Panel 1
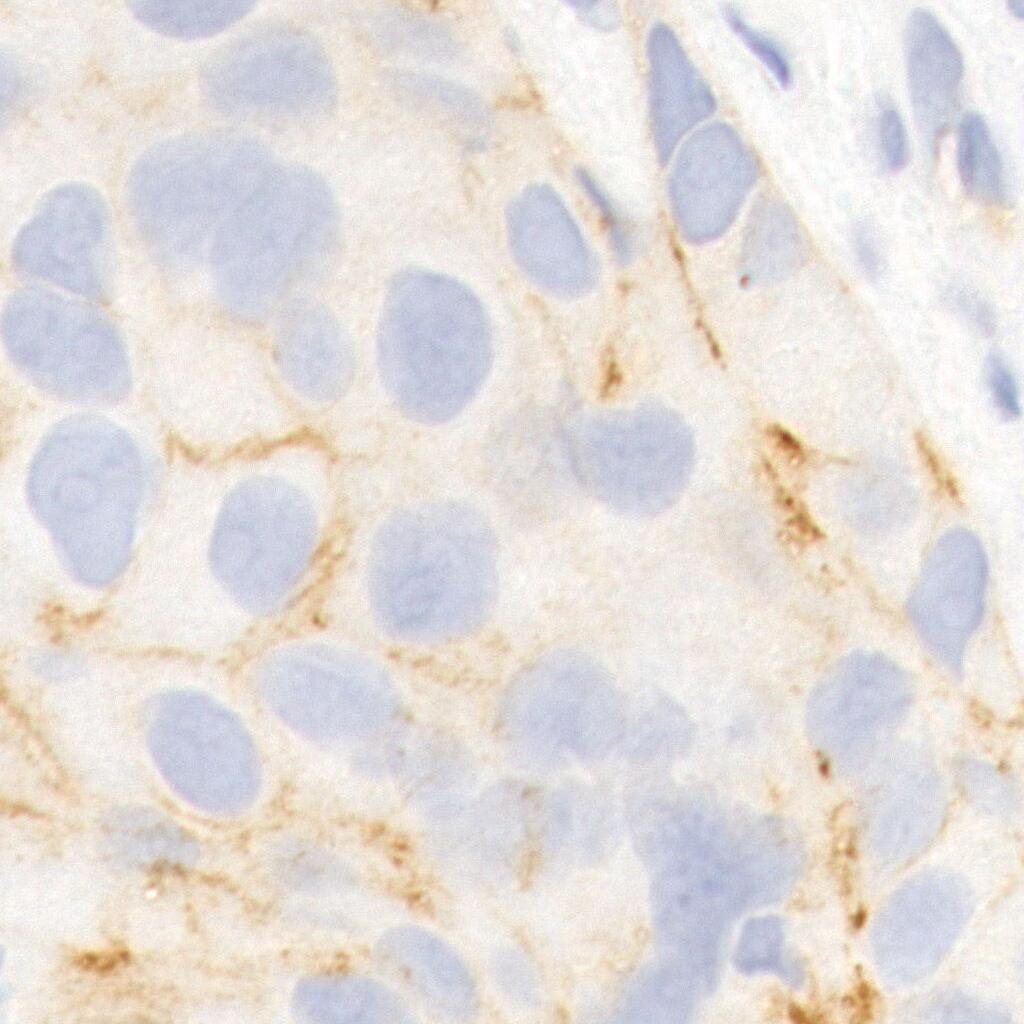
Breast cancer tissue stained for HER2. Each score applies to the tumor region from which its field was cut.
The region scores 1+, which is negative. One field does not decide a patient's score, which is read over all tumor cells in the specimen.
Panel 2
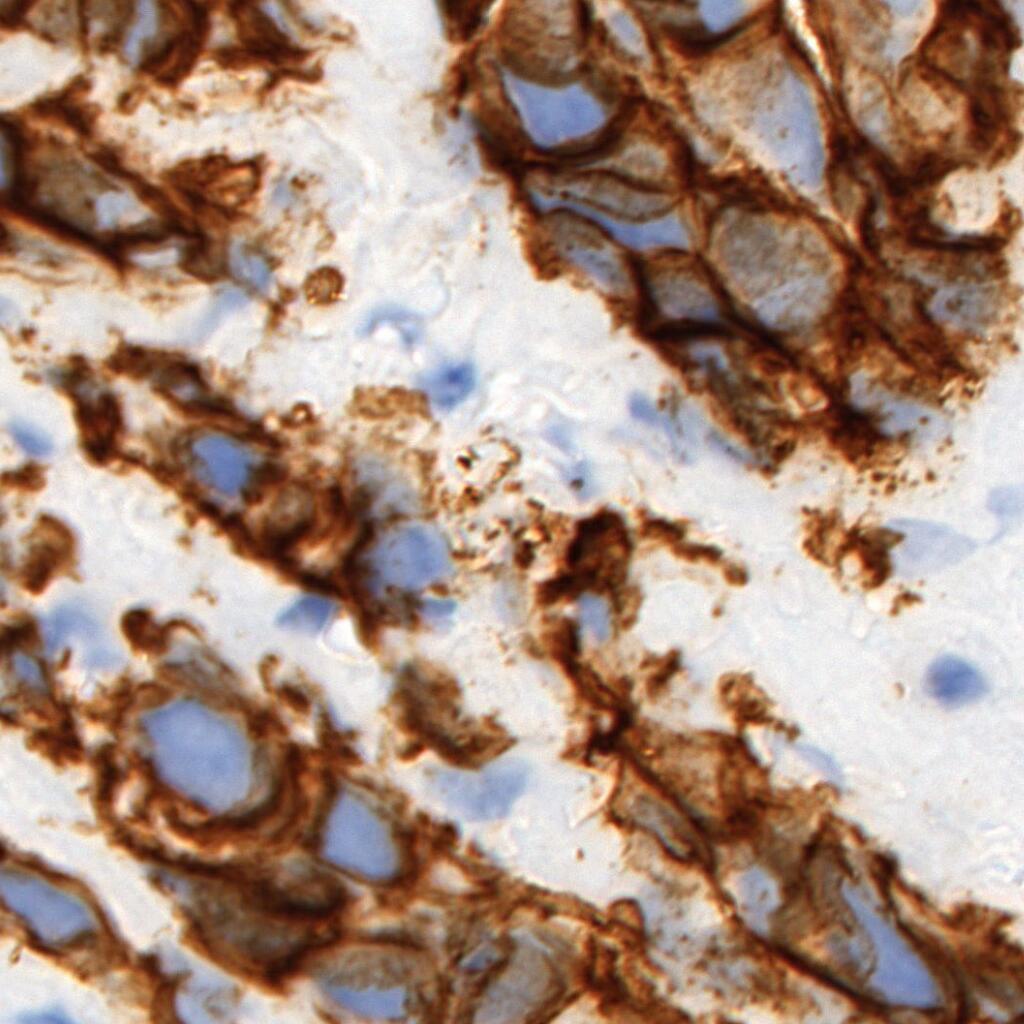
The region scores 3+, which is positive.
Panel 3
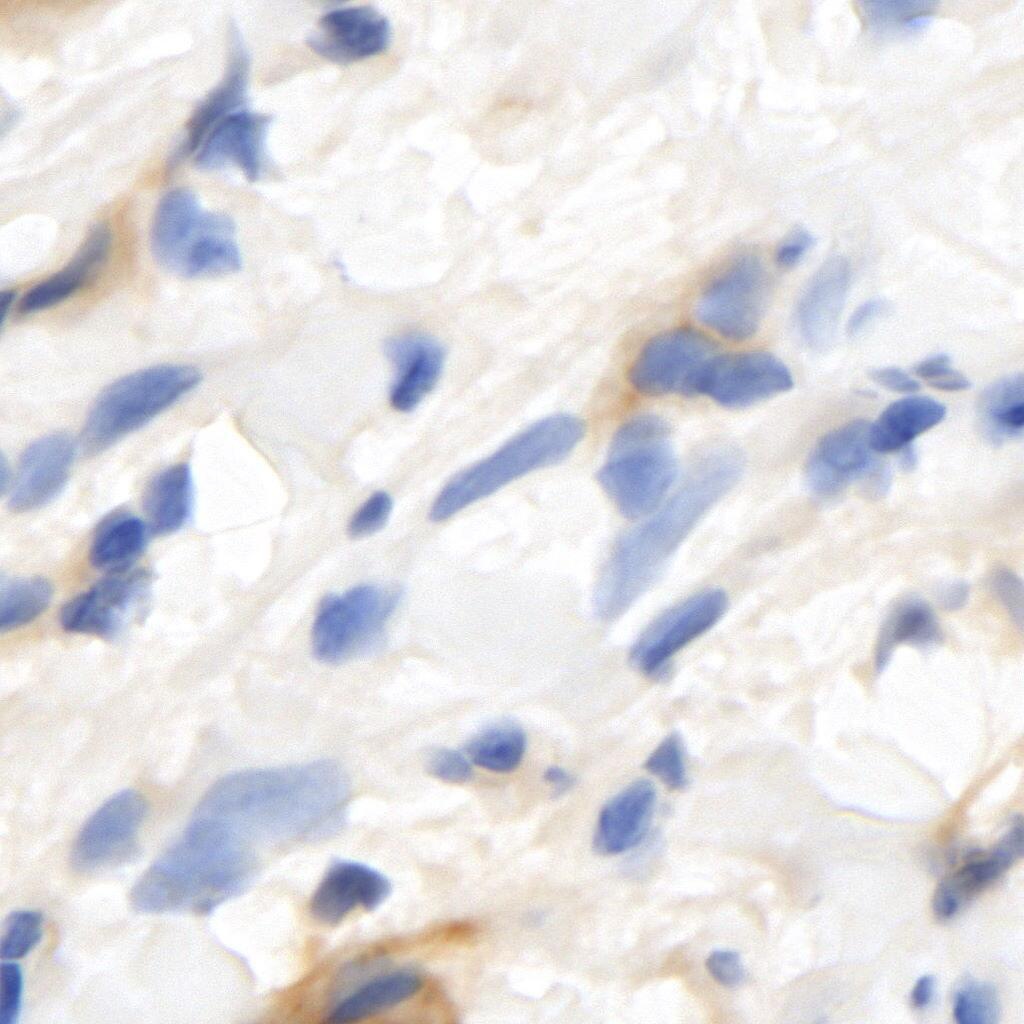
Region's HER2 IHC score: 1+, negative.